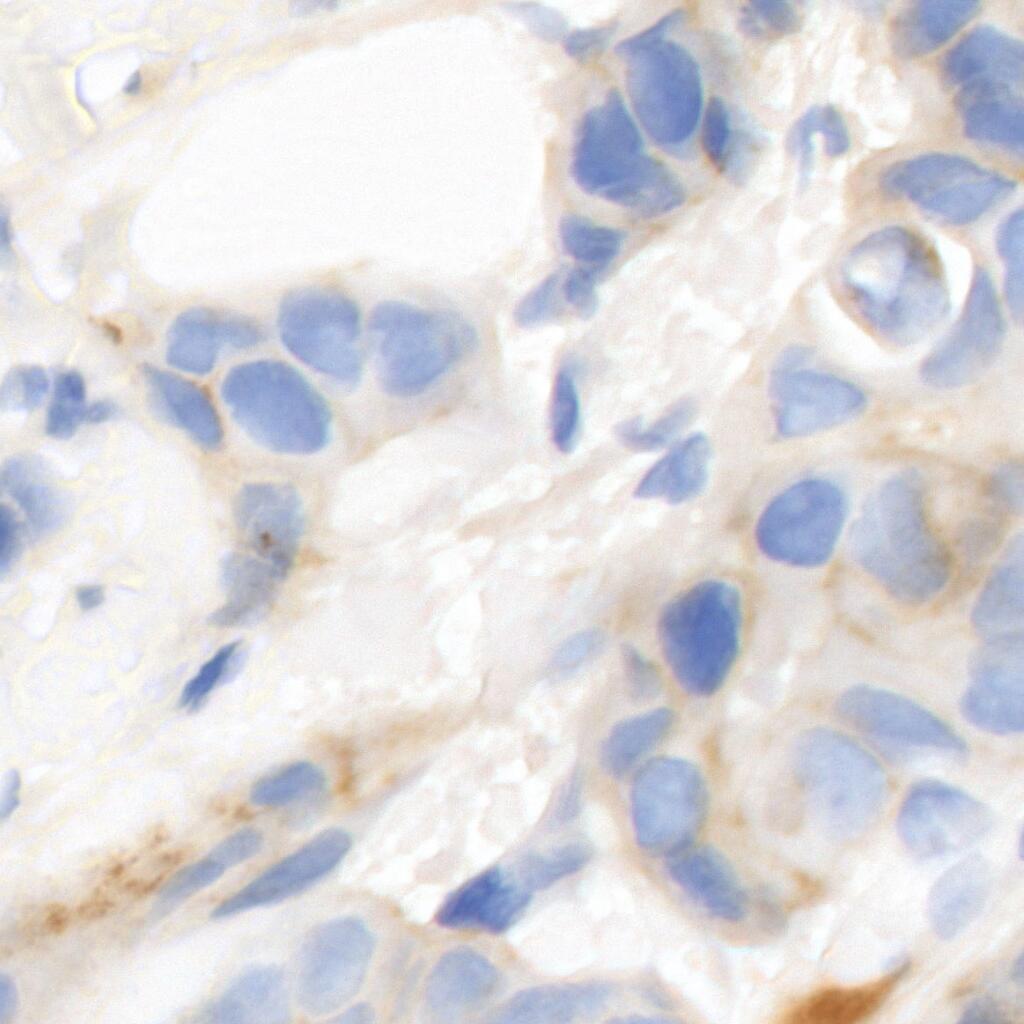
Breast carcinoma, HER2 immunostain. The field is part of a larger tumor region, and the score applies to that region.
{"region_her2_score": "1+", "interpretation": "negative"}